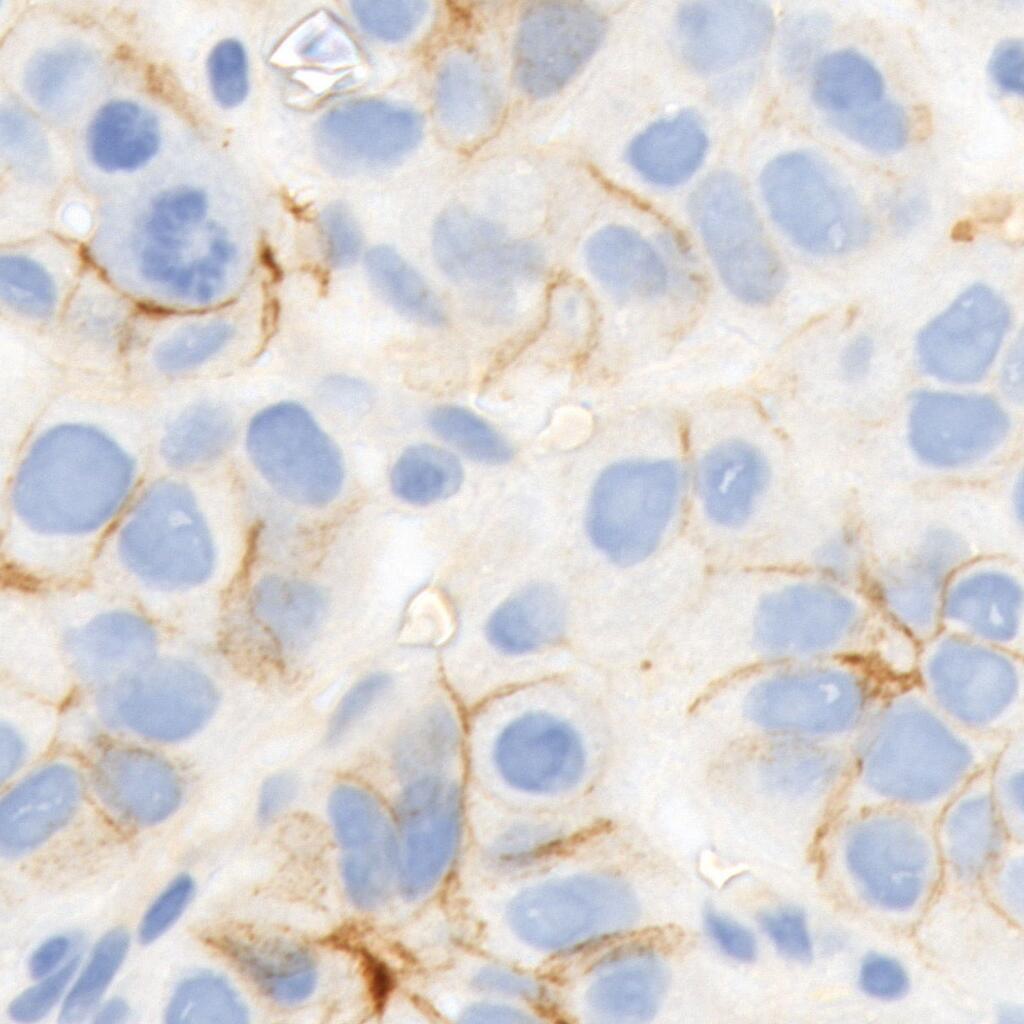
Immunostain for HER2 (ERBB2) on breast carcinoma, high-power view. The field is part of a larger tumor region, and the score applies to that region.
The region is negative for HER2 by immunohistochemistry (score 1+). One field does not decide a patient's score, which is read over all tumor cells in the specimen.